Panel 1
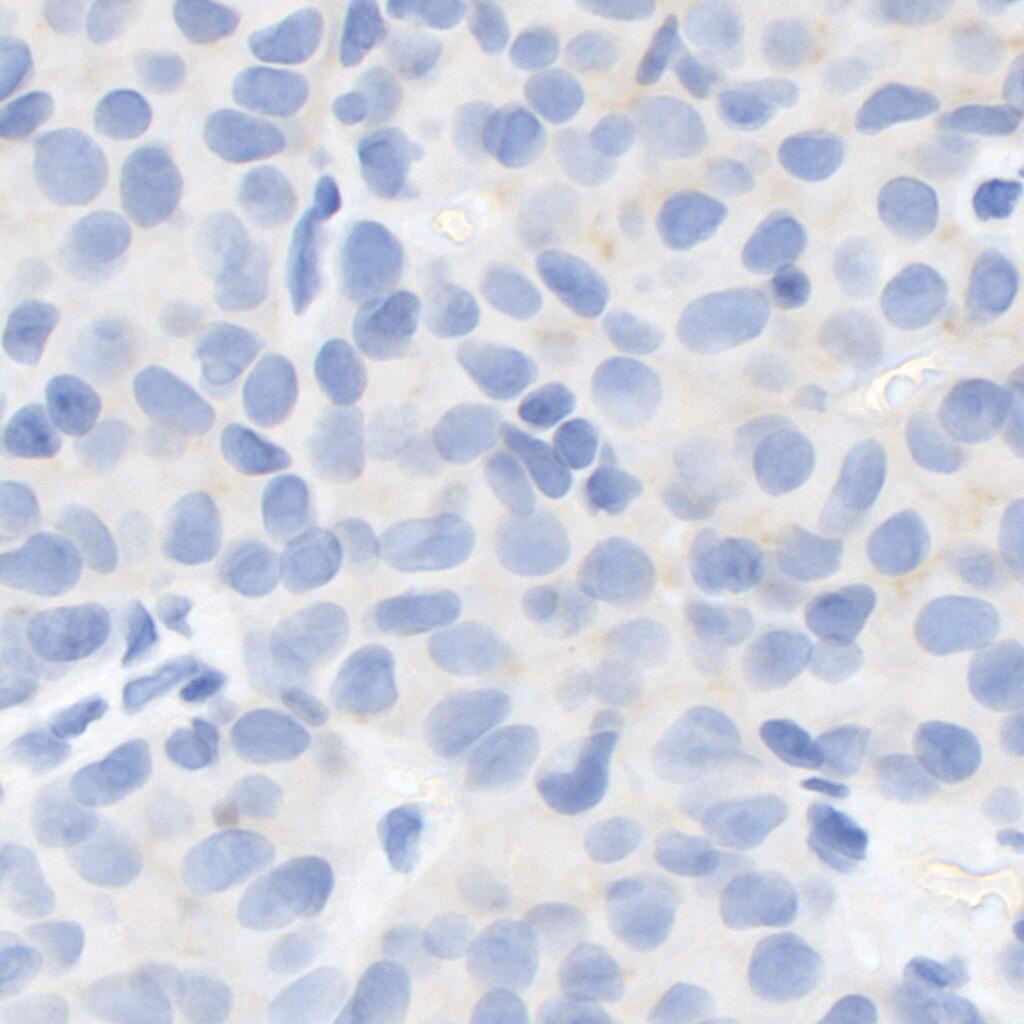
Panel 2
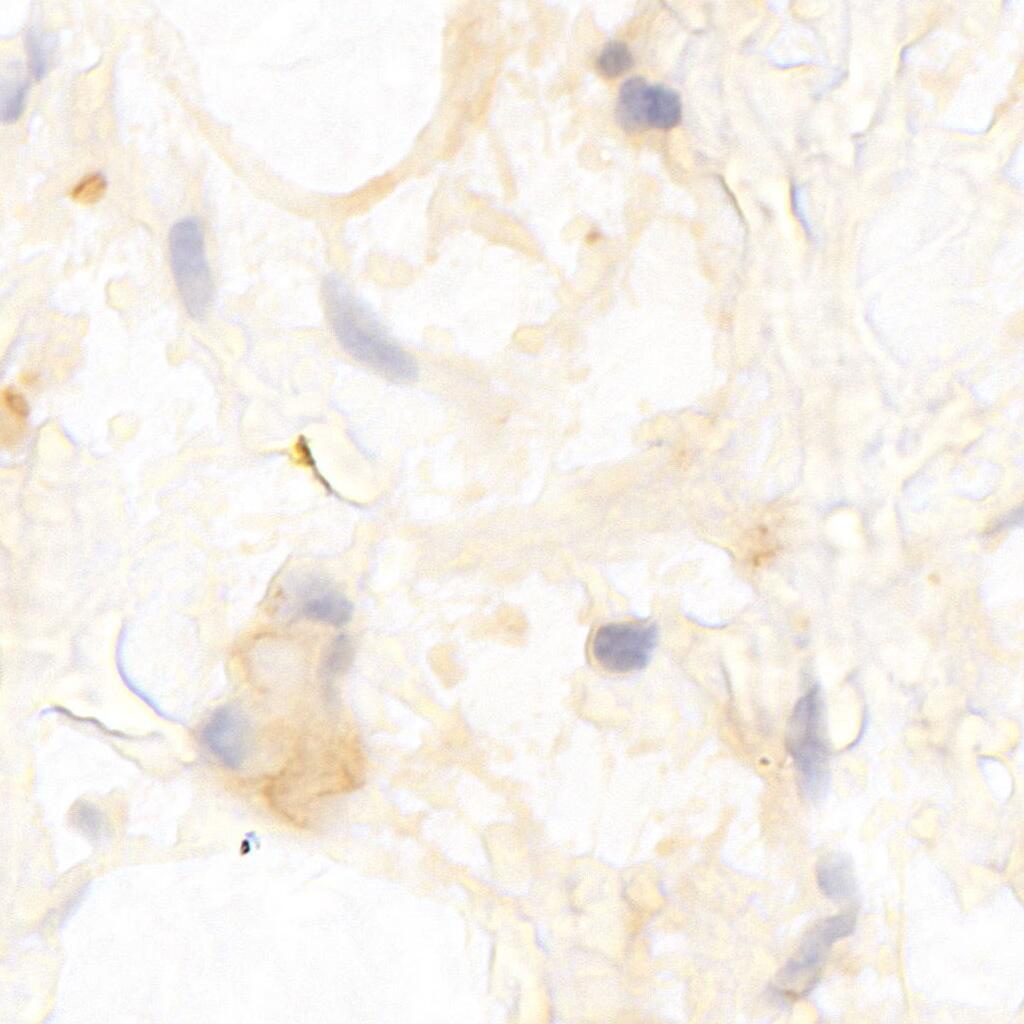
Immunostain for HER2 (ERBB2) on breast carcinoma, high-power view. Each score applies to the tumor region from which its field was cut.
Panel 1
The region scores 0, which is negative.
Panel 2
The region scores 1+, which is negative.